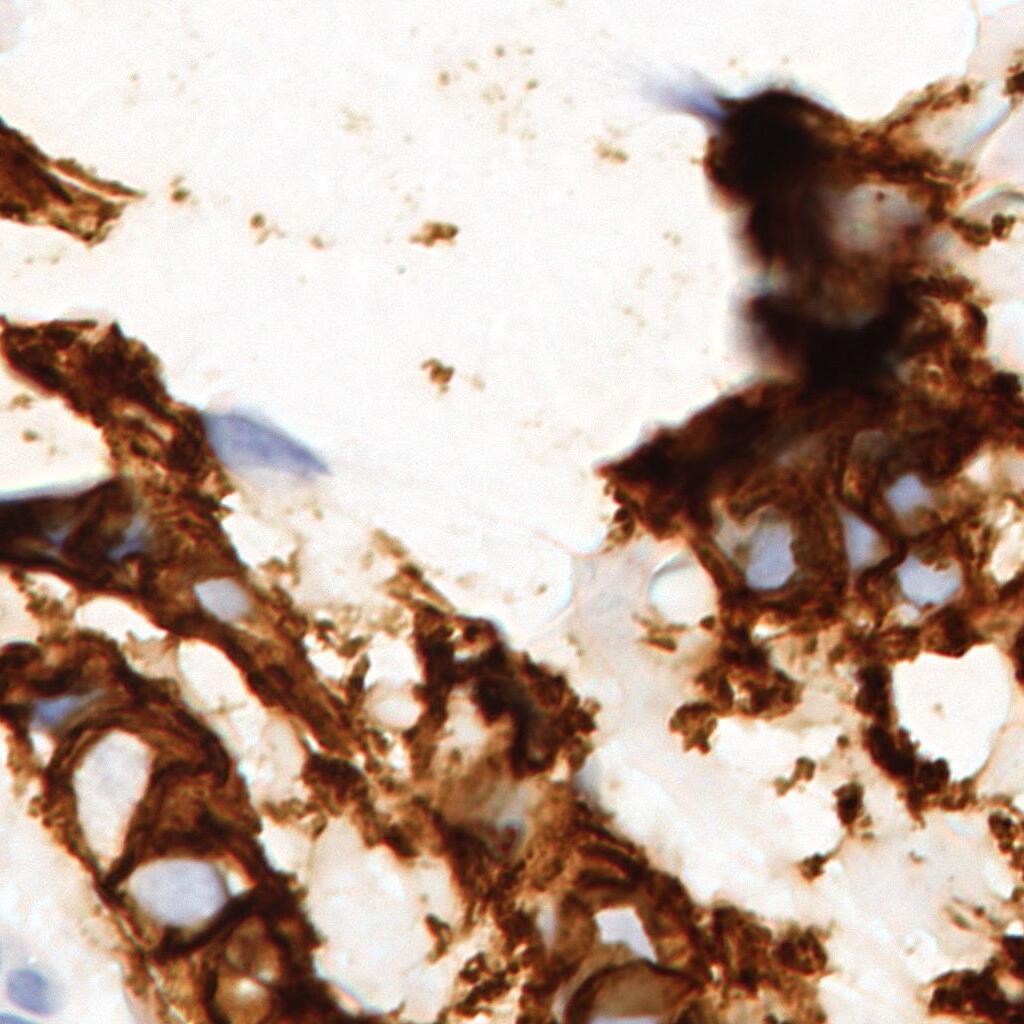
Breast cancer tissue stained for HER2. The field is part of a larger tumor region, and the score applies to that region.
The region scores 3+, a score defined as intense, complete circumferential membrane staining in over 10% of tumor cells. The result is positive.